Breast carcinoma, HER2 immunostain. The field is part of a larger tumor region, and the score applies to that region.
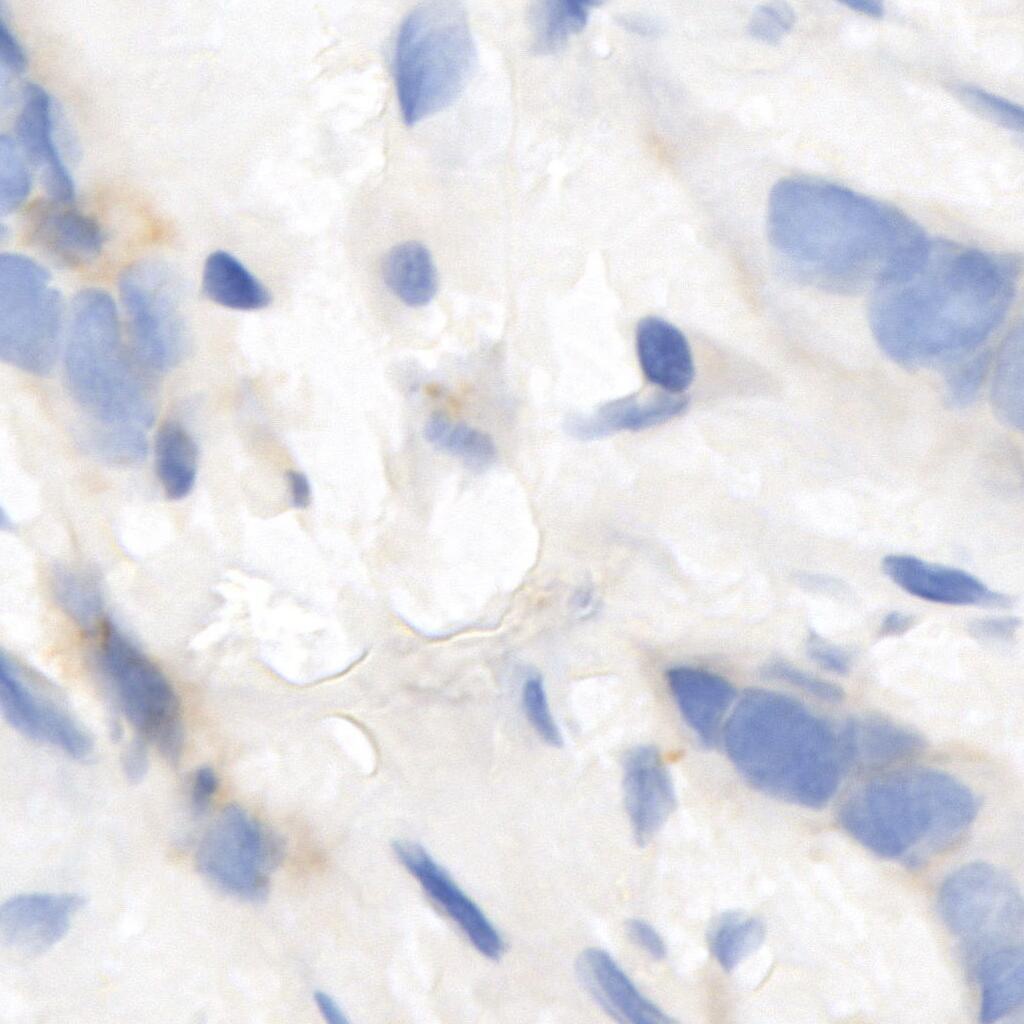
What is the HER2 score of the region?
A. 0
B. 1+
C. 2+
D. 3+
B. 1+